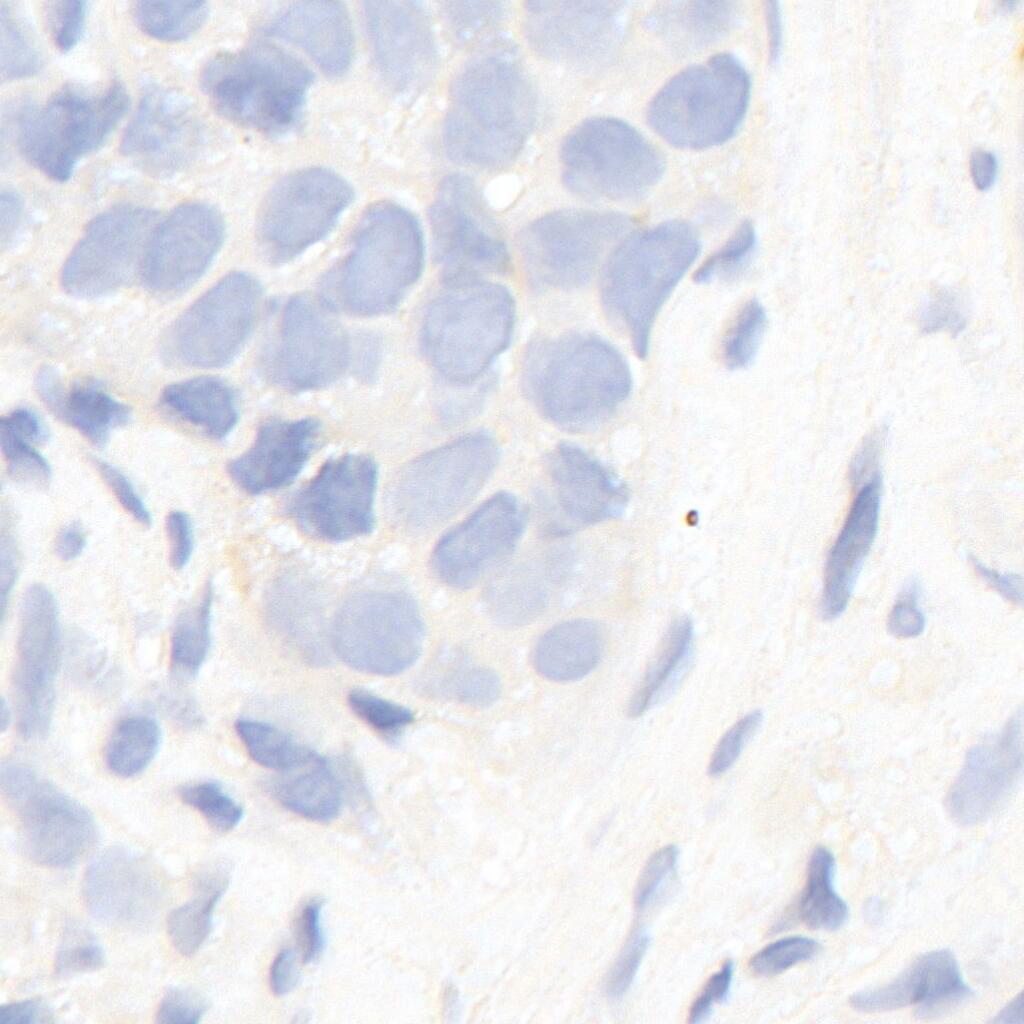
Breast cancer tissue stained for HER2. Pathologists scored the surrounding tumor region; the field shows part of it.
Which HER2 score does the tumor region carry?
IHC score of the tumor region: 0, negative.